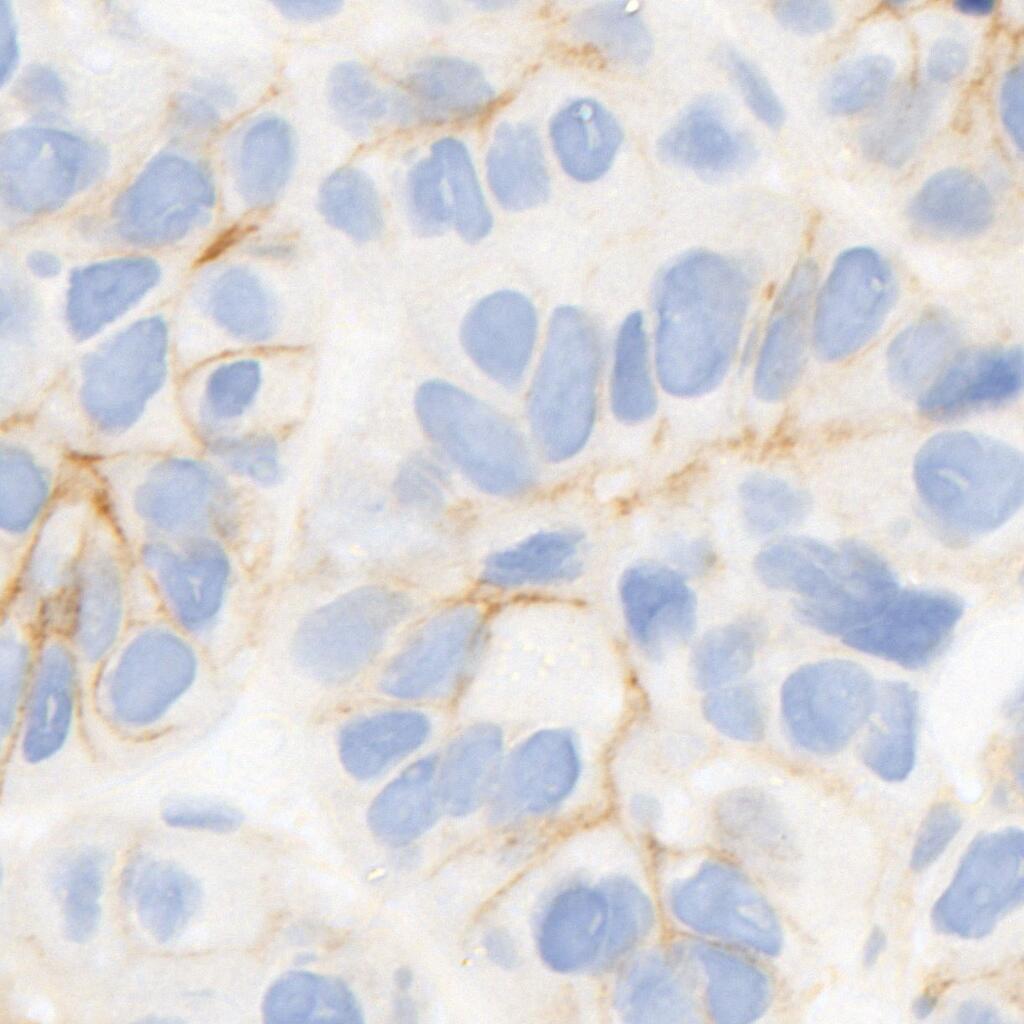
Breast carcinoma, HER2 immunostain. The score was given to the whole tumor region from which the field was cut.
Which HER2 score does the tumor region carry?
The region scores 1+, which is negative.